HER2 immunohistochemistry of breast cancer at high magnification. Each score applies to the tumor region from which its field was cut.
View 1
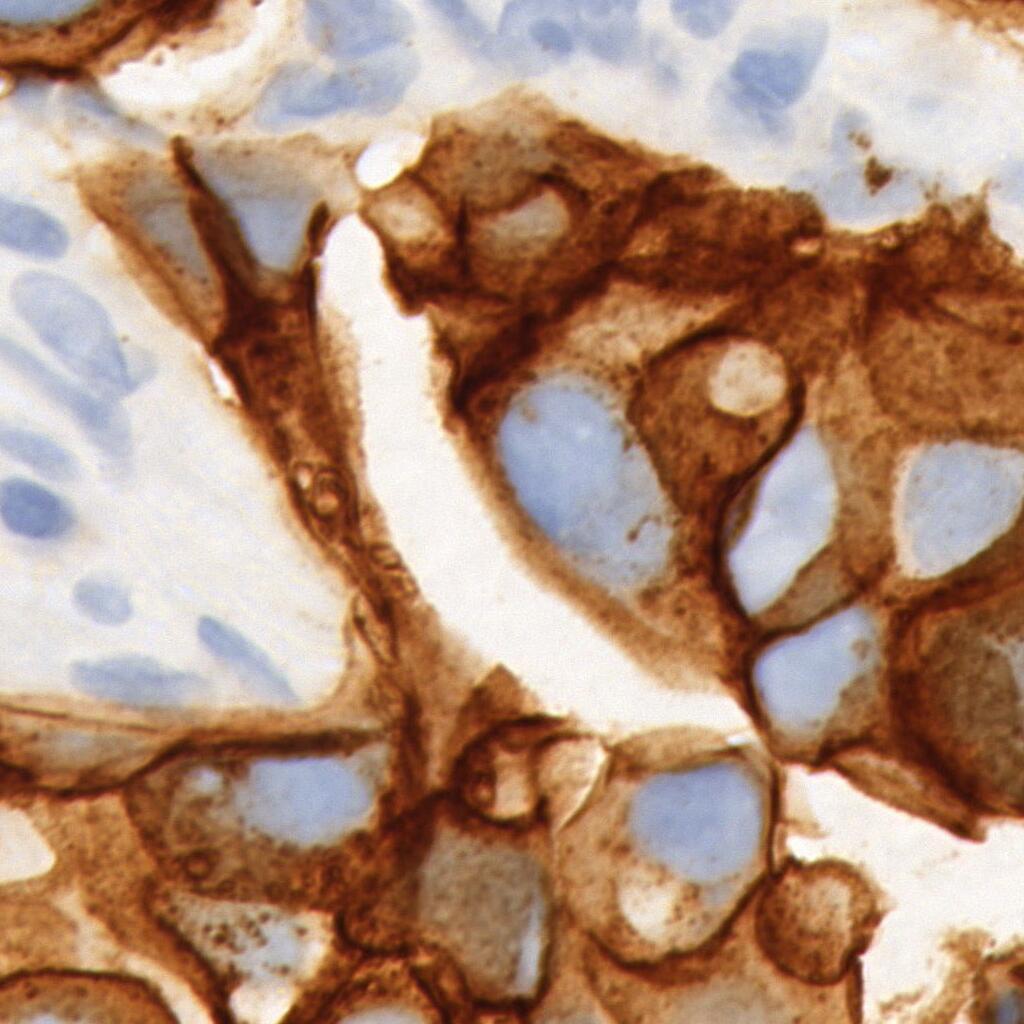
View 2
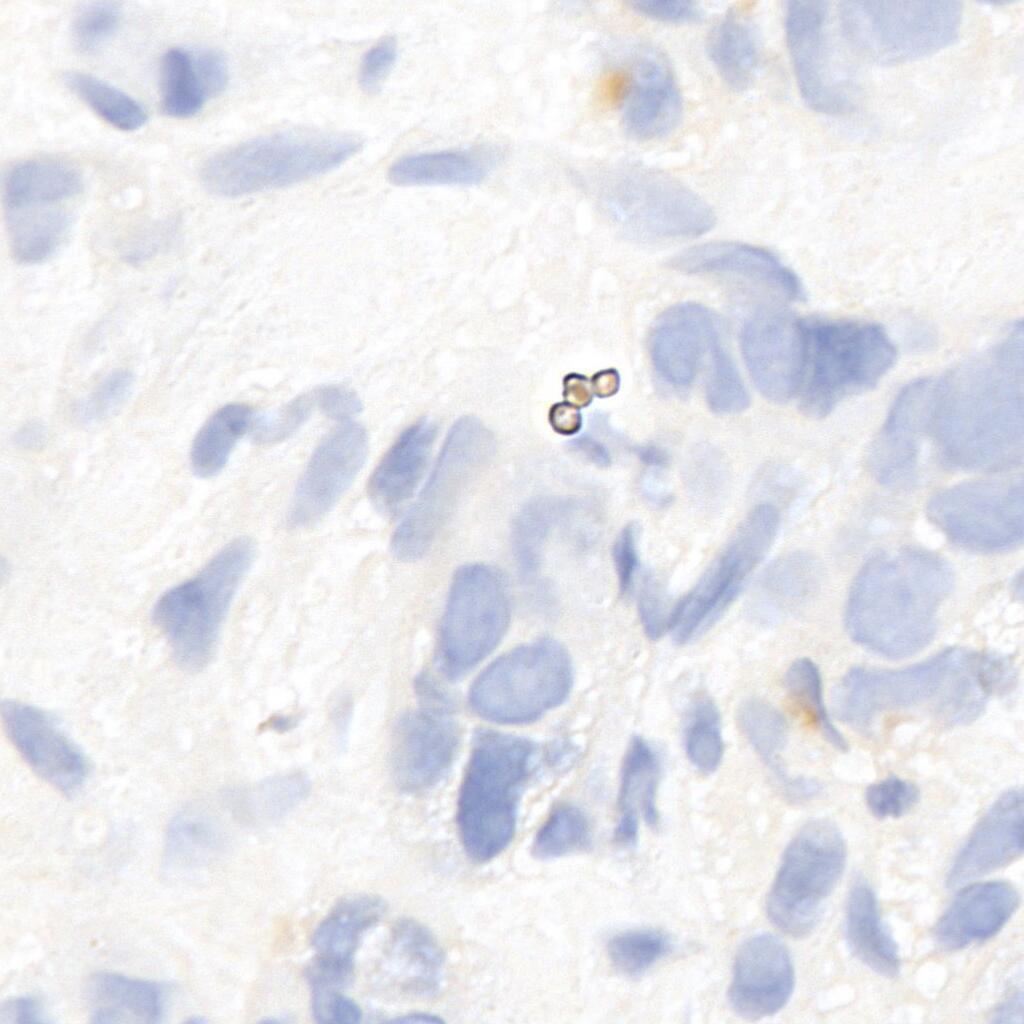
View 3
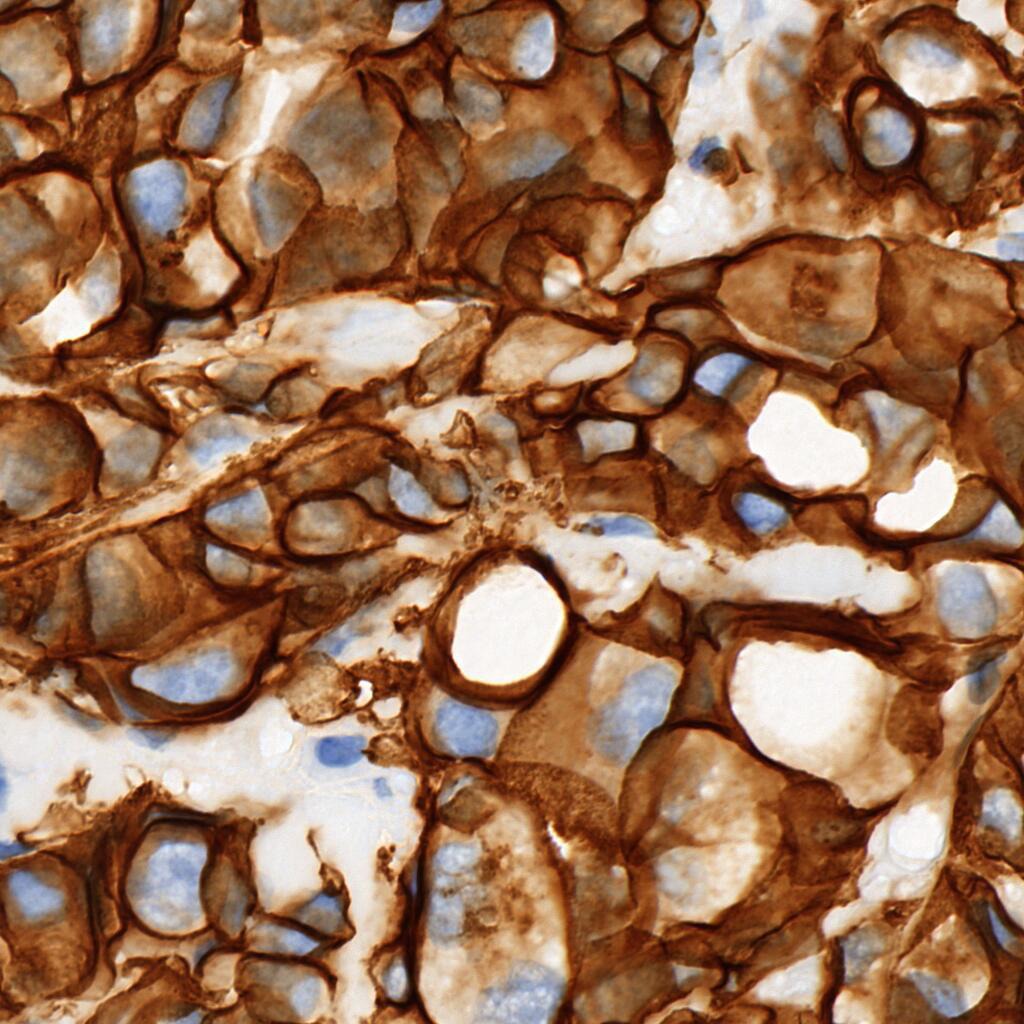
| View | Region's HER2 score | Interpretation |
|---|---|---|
| 1 | 3+ | positive |
| 2 | 0 | negative |
| 3 | 3+ | positive |